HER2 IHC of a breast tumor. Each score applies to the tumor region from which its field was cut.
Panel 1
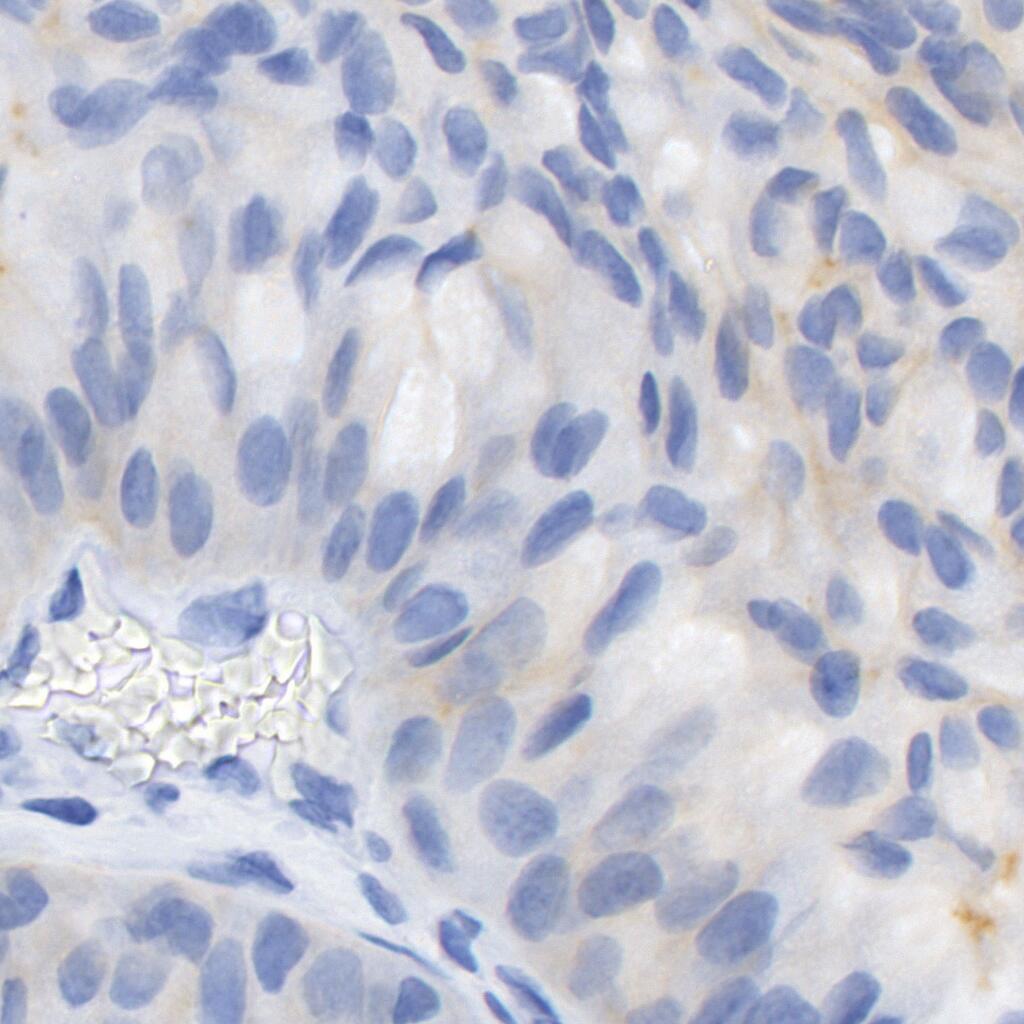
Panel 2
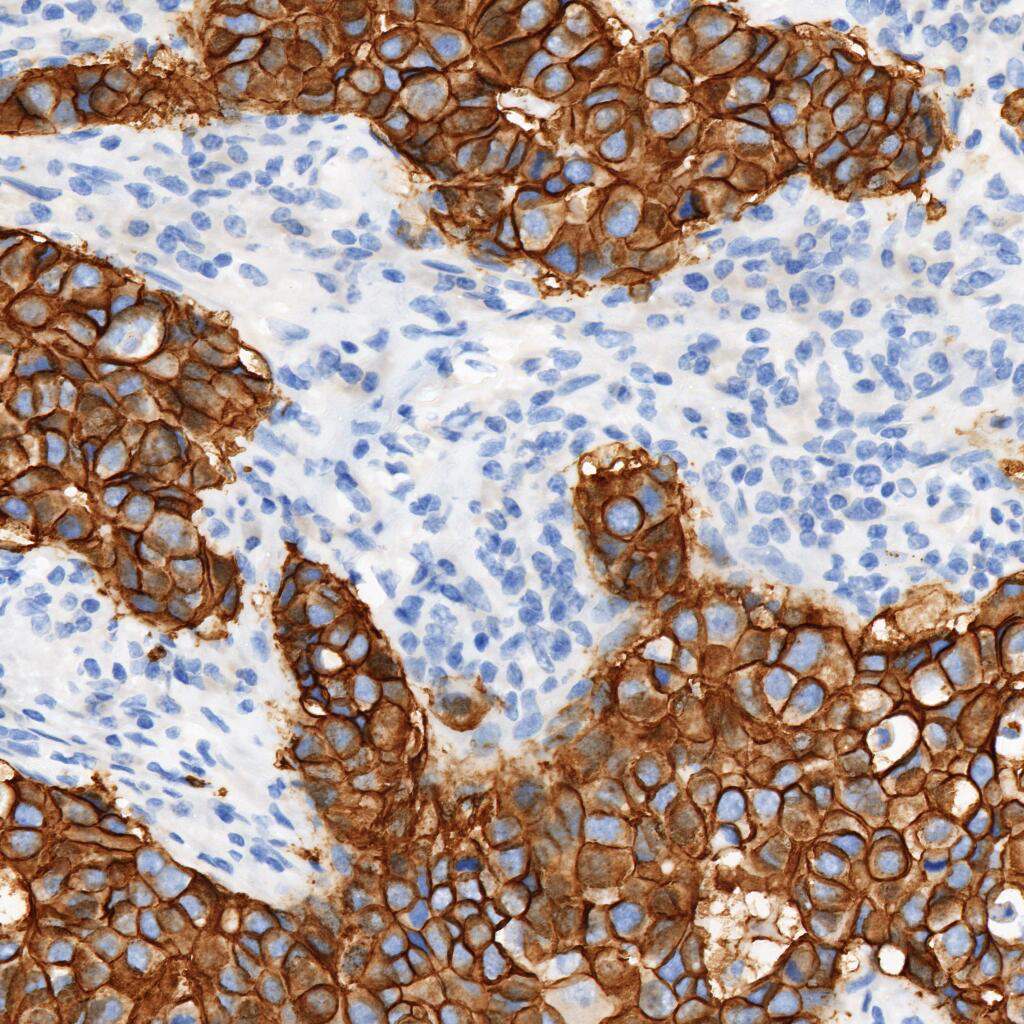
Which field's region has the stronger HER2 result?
The region of Panel 2 (3+) scores higher than the region of Panel 1 (0).
Panel 1: negative.
Panel 2: positive.